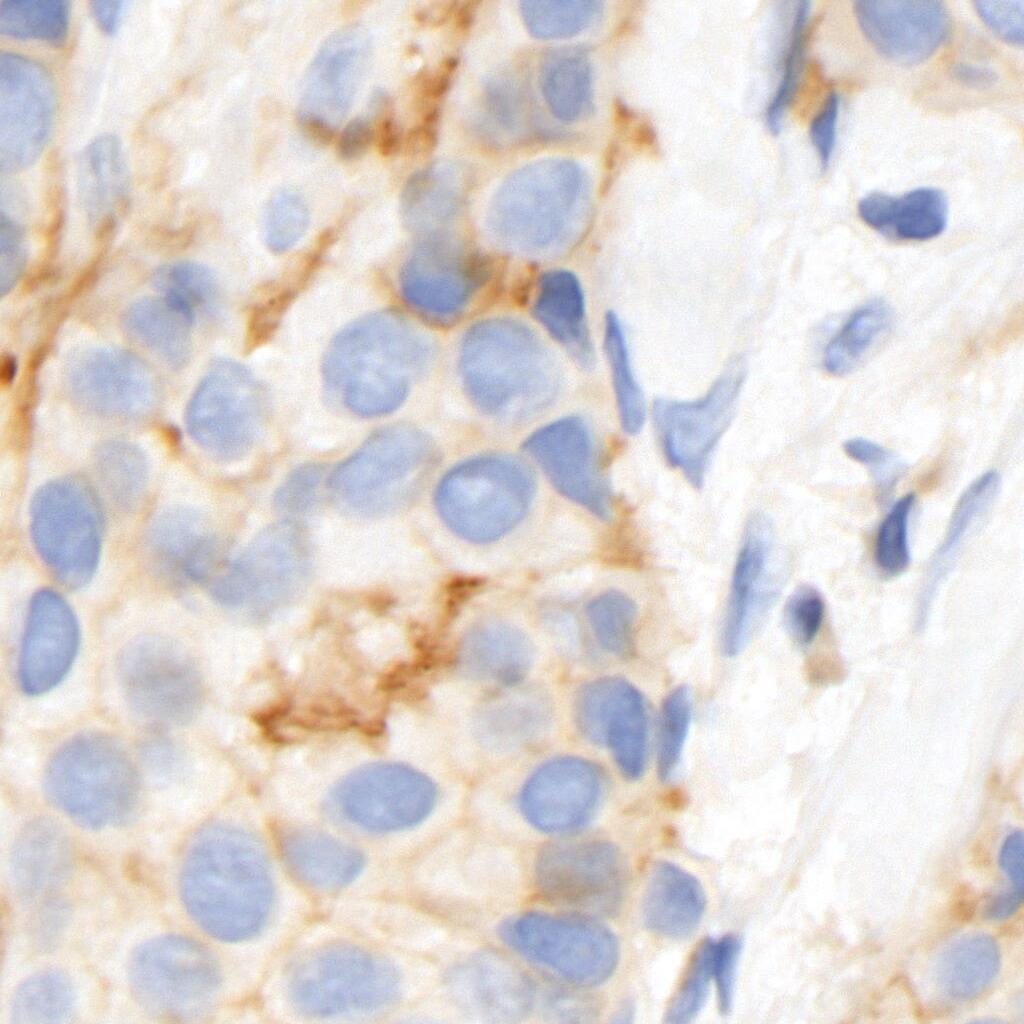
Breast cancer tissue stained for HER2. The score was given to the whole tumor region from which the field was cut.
Region's HER2 IHC score: 2+ (equivocal).